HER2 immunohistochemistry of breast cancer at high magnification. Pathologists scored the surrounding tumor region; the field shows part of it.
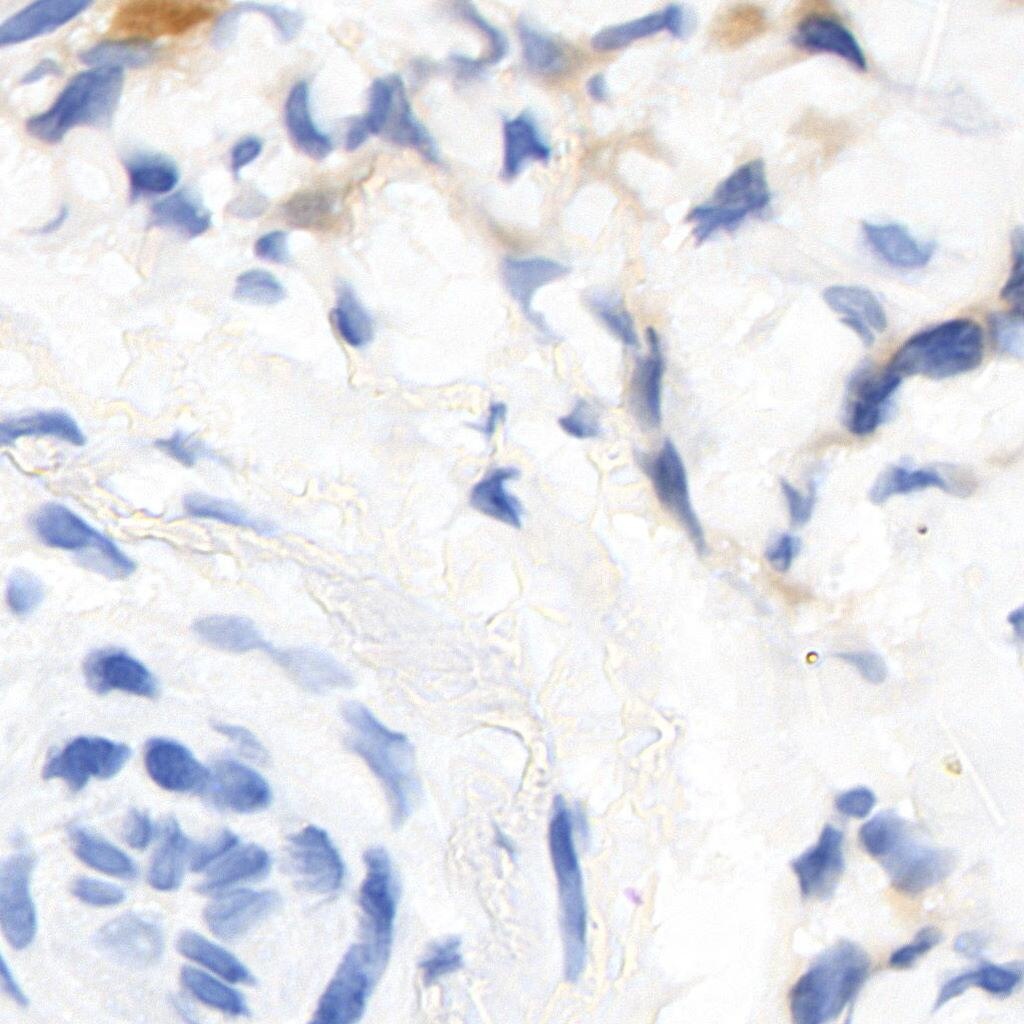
Region's HER2 IHC score: 0 (negative).